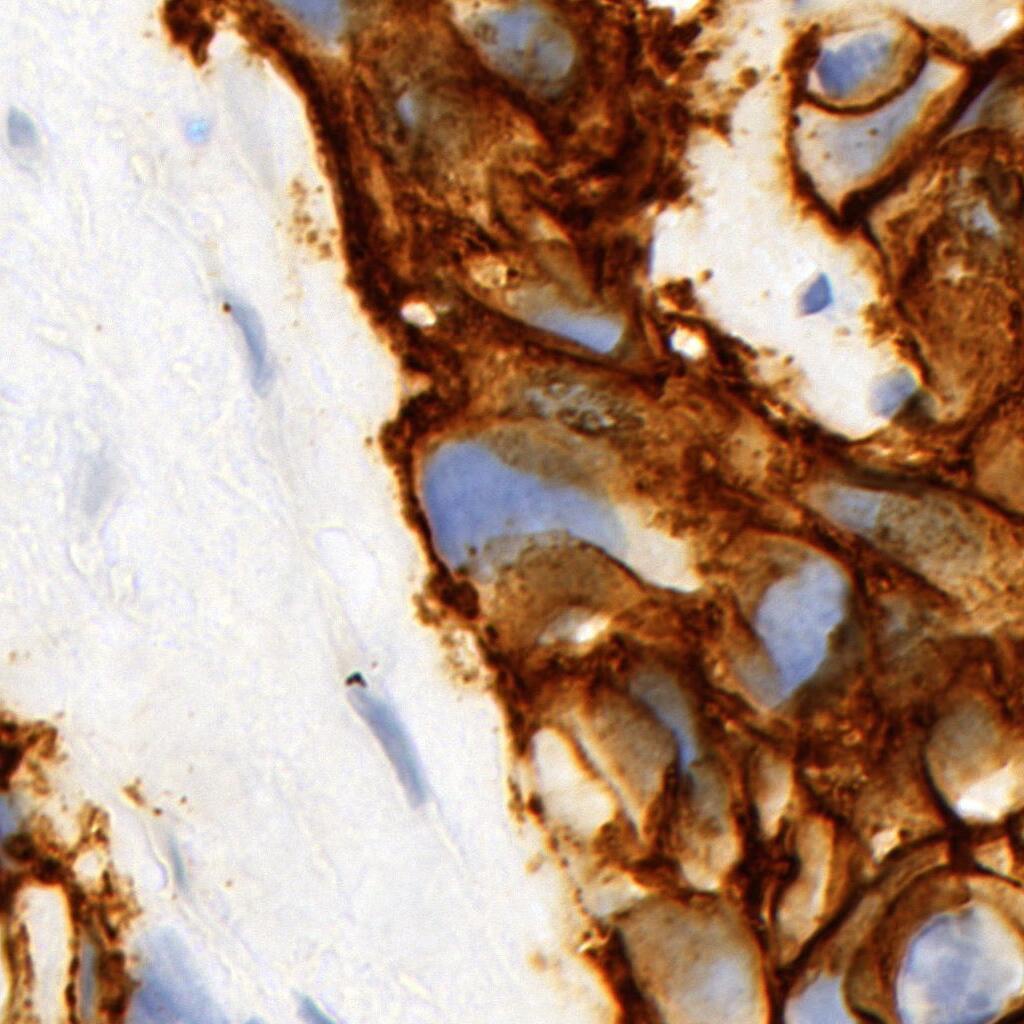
Breast cancer tissue stained for HER2.
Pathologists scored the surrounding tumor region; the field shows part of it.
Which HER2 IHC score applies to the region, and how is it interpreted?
HER2 score of the region: 3+, positive. This score means intense, complete circumferential membrane staining in over 10% of tumor cells.